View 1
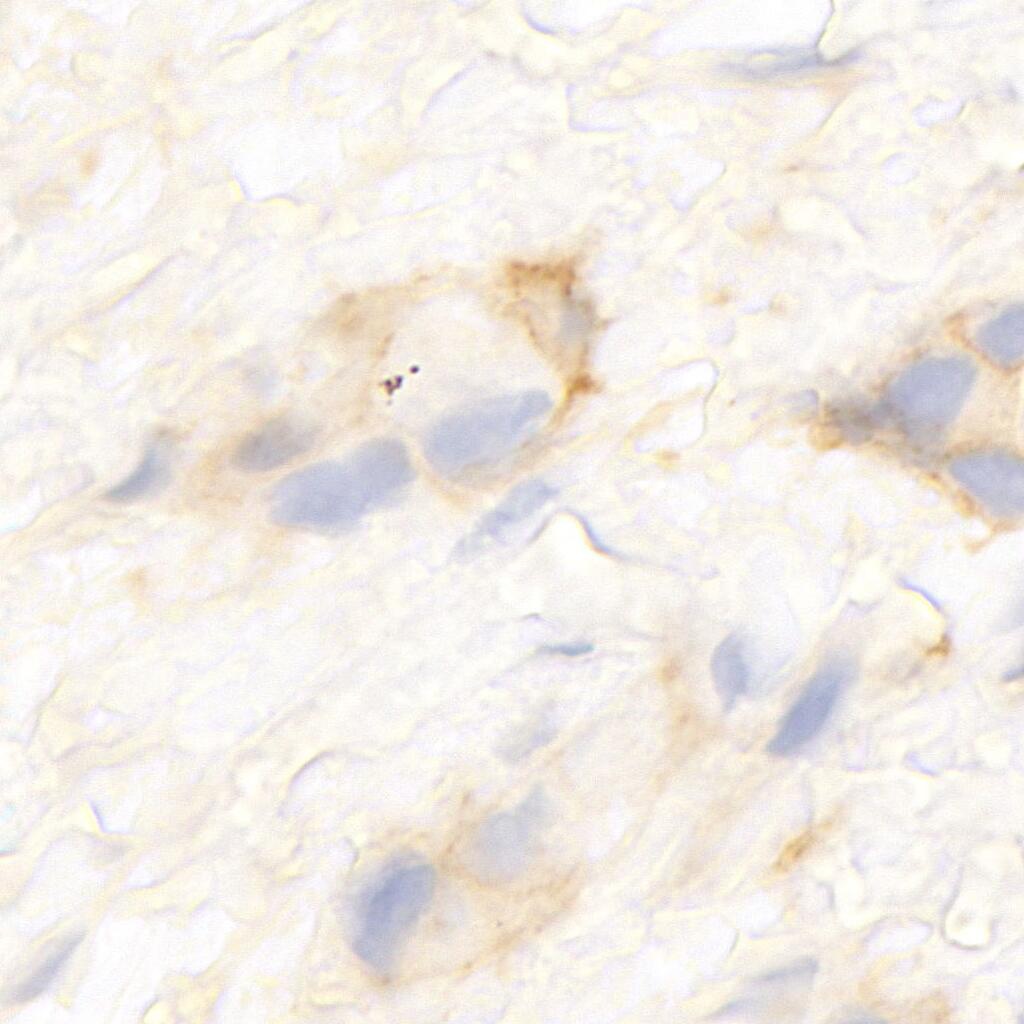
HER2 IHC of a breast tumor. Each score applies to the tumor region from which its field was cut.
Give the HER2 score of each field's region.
IHC score of the tumor region: 1+ (negative).
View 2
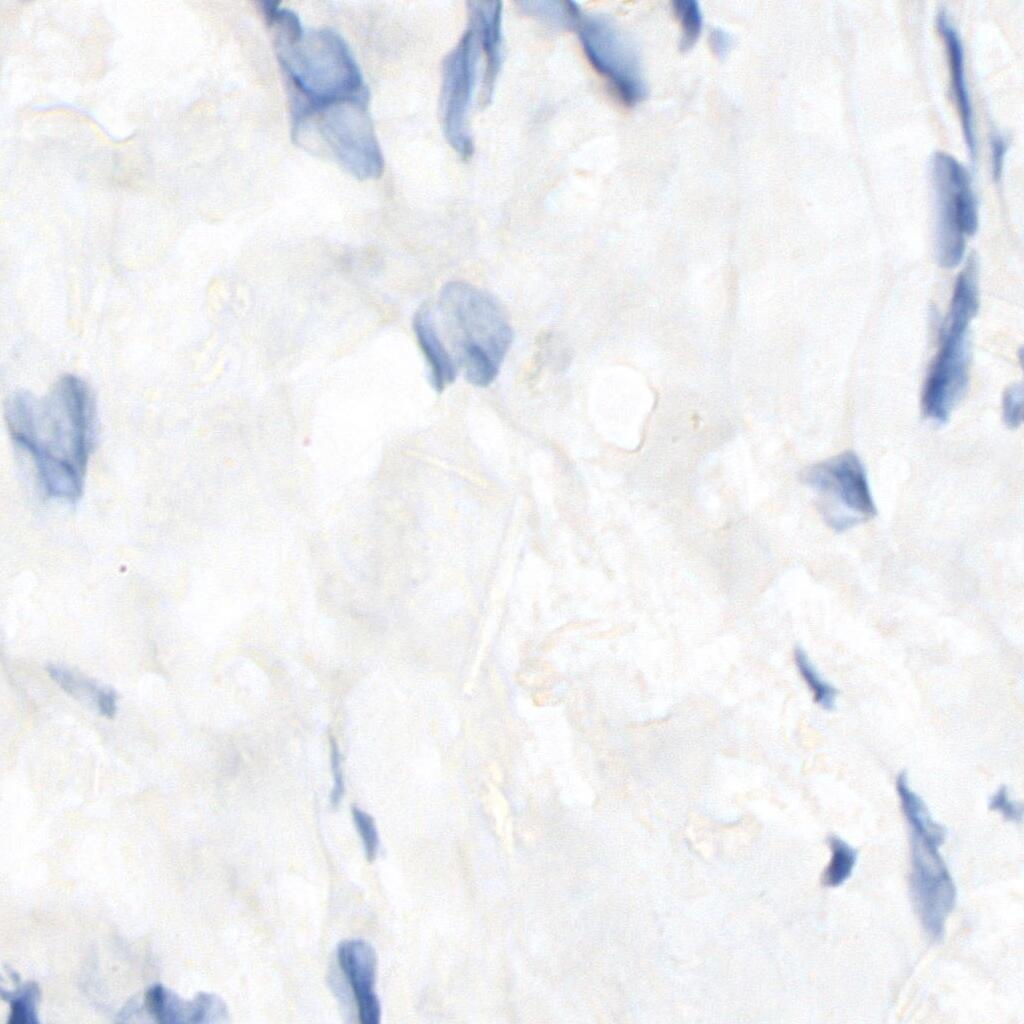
The region is negative for HER2 by immunohistochemistry (score 0).
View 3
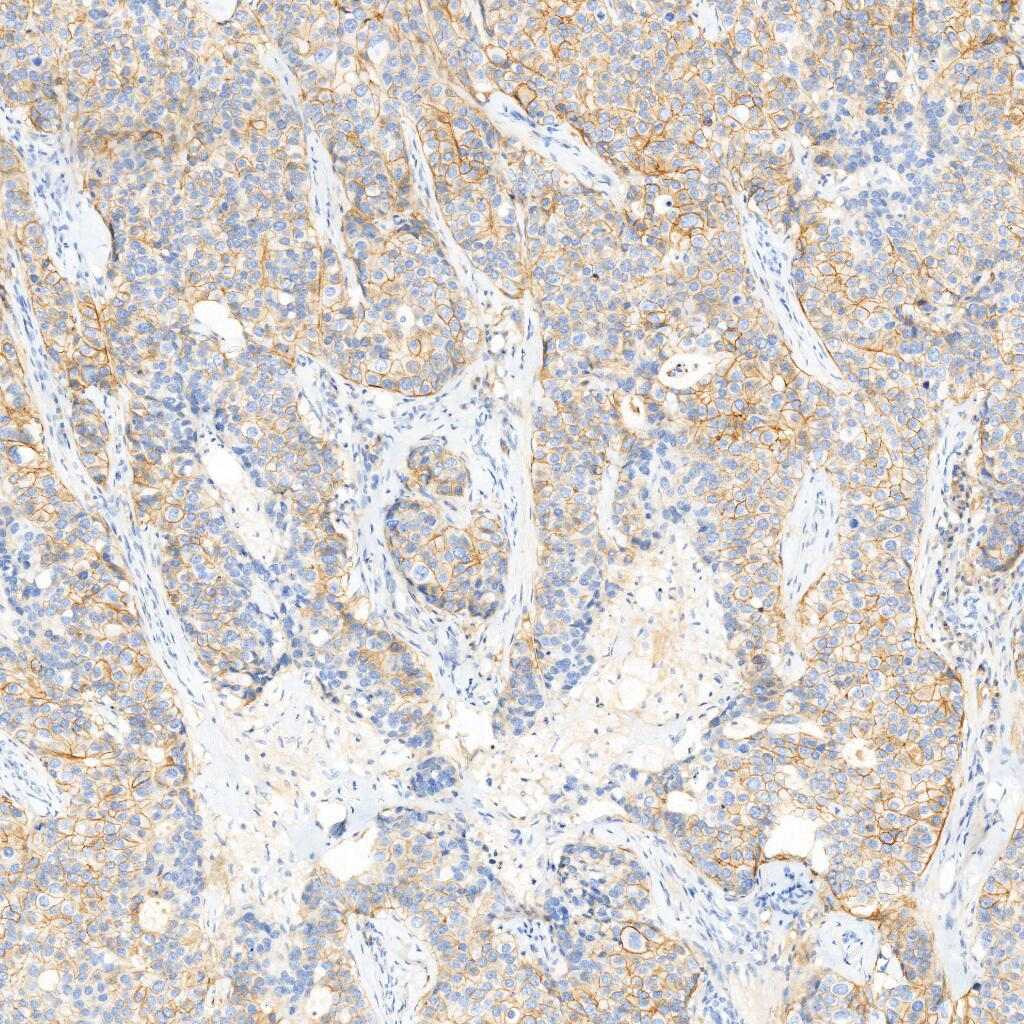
The region scores 2+, a score defined as weak to moderate complete membrane staining in more than 10% of tumor cells. The result is equivocal.
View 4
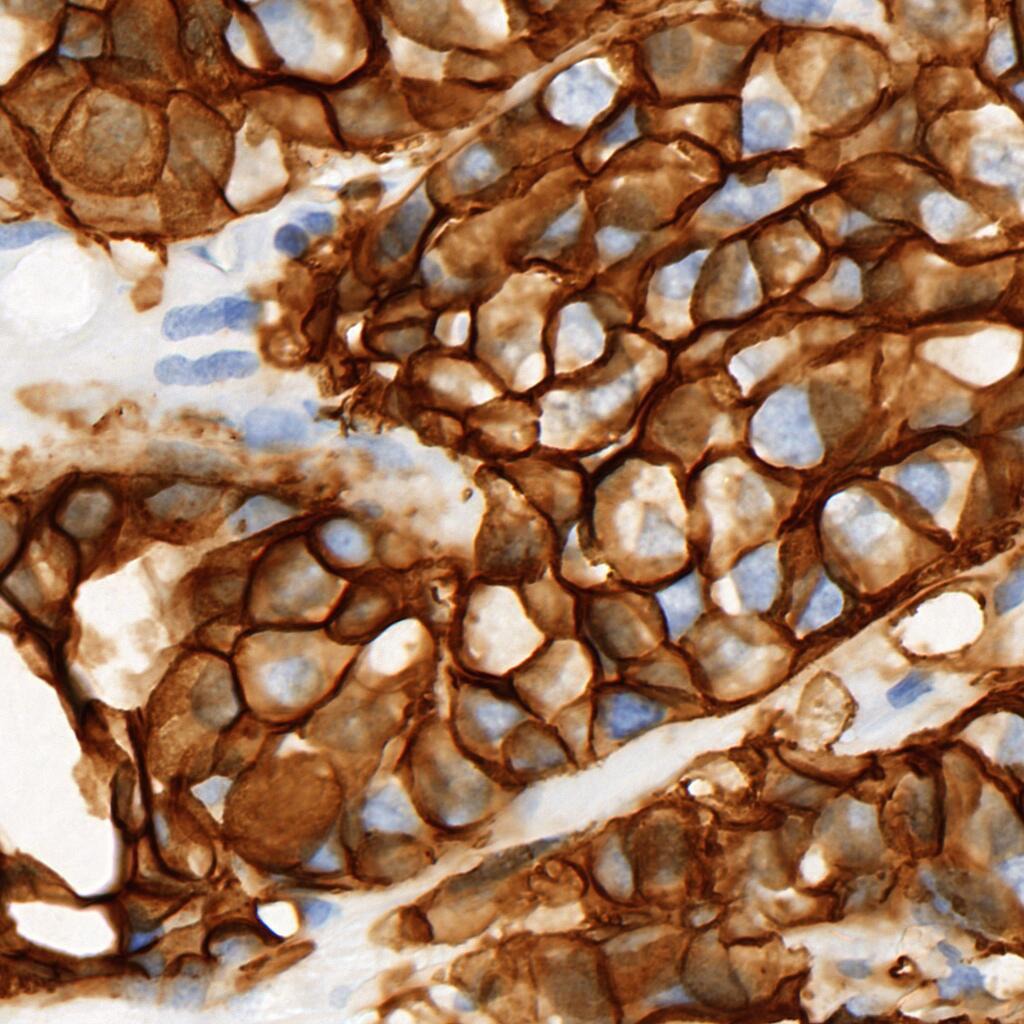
Region's HER2 IHC score: 3+, positive. This score means intense, complete circumferential membrane staining in over 10% of tumor cells.